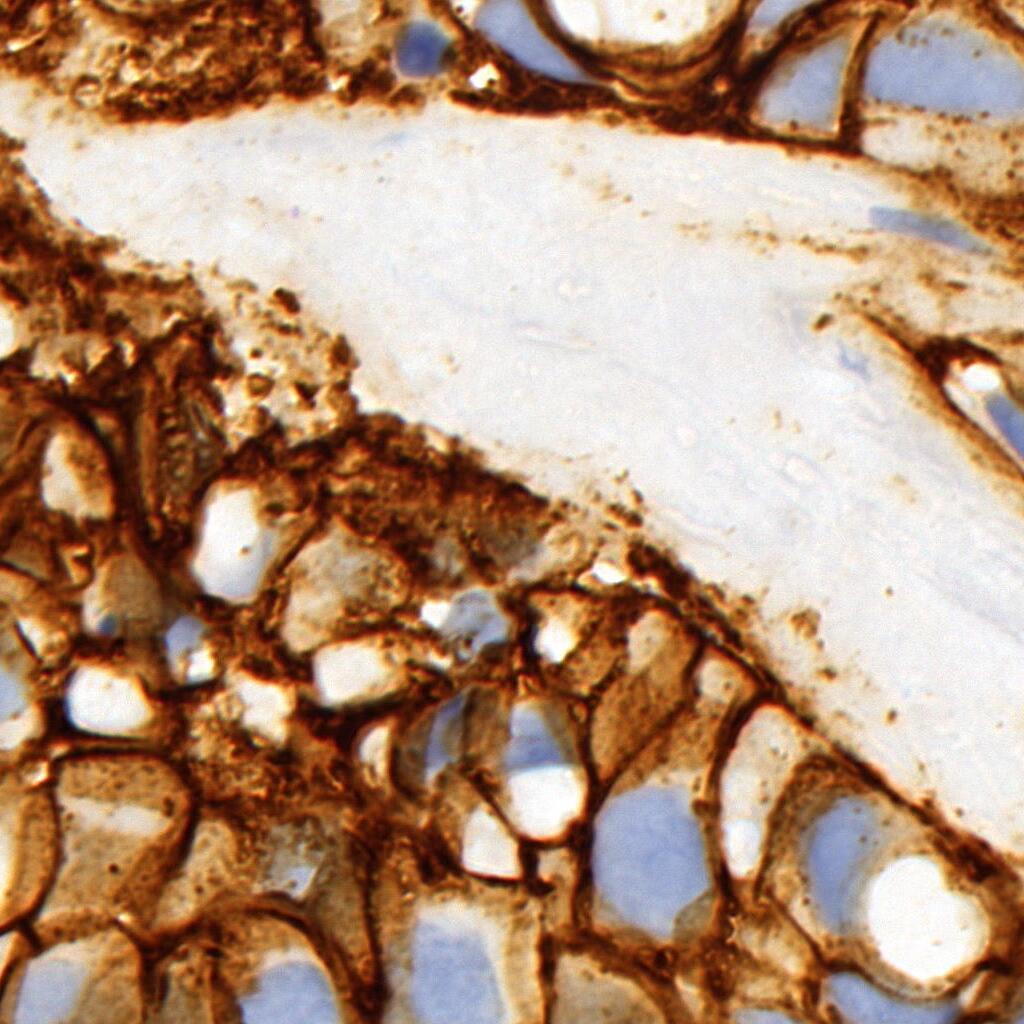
Breast cancer tissue stained for HER2.
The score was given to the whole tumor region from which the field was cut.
{"region_her2_score": "3+", "interpretation": "positive"}